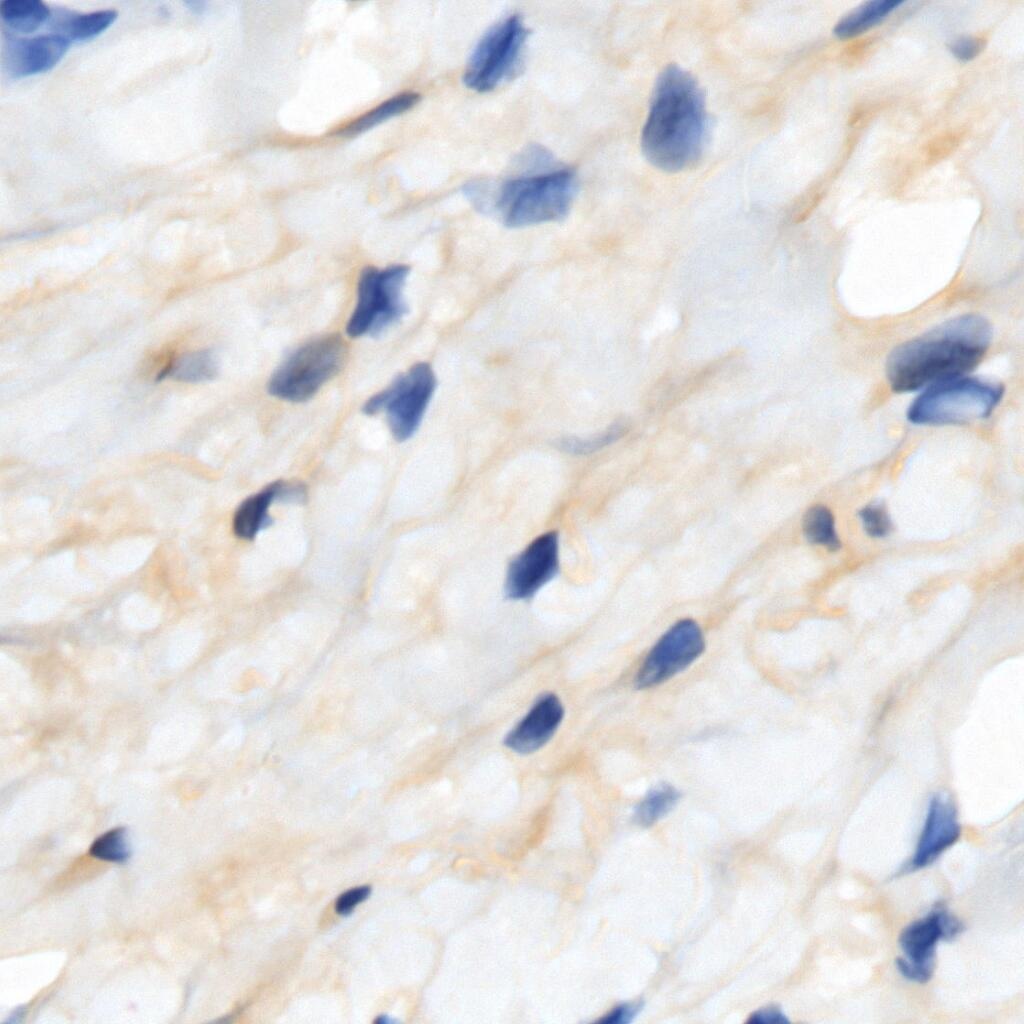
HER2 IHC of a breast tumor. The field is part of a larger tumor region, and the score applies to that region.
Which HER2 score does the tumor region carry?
IHC score of the tumor region: 0, negative.